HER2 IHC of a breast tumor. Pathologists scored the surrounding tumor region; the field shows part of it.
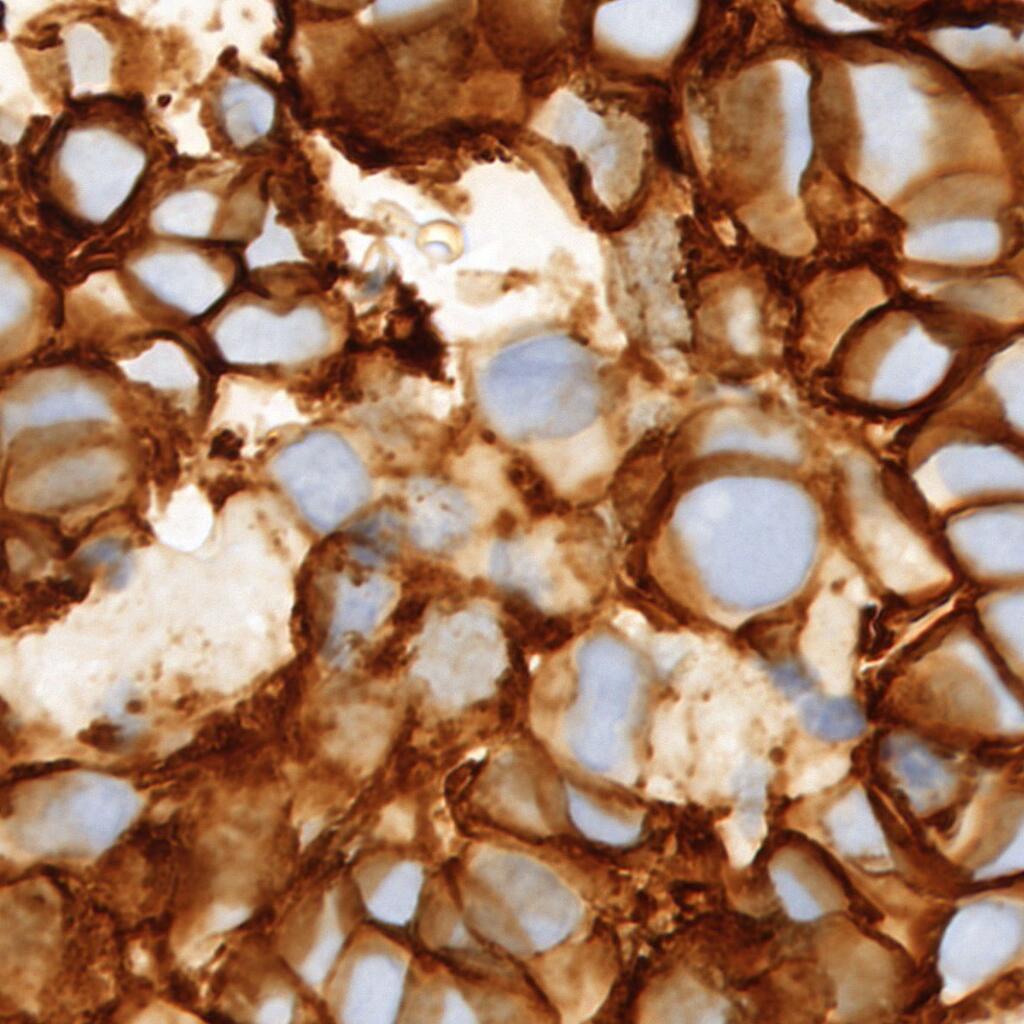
HER2 score of the region: 3+
Interpretation: positive